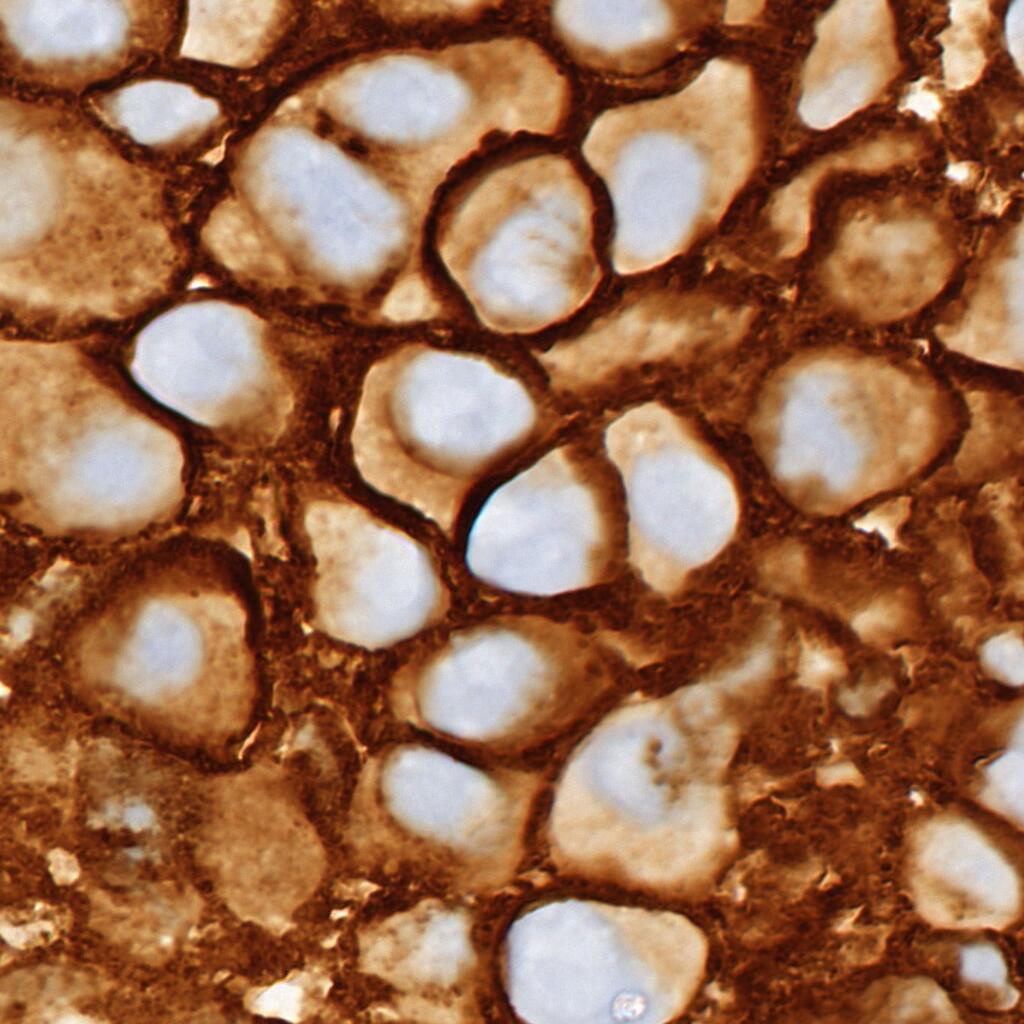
Breast cancer tissue stained for HER2.
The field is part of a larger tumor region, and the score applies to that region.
The region scores 3+, a score defined as intense, complete circumferential membrane staining in over 10% of tumor cells. The result is positive. A patient's HER2 score is read over the whole tumor, not one field.